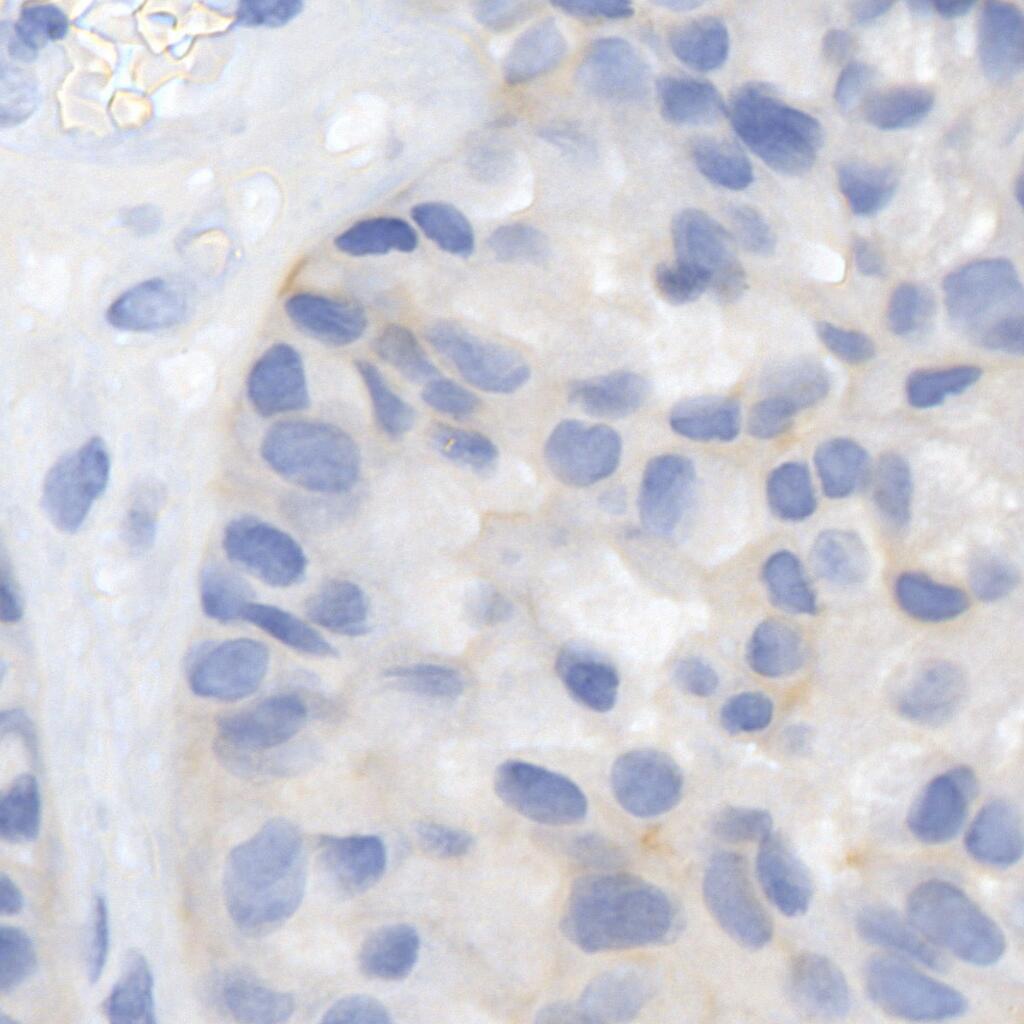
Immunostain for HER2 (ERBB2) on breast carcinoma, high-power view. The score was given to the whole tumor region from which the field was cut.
HER2 score of the region: 0
Interpretation: negative